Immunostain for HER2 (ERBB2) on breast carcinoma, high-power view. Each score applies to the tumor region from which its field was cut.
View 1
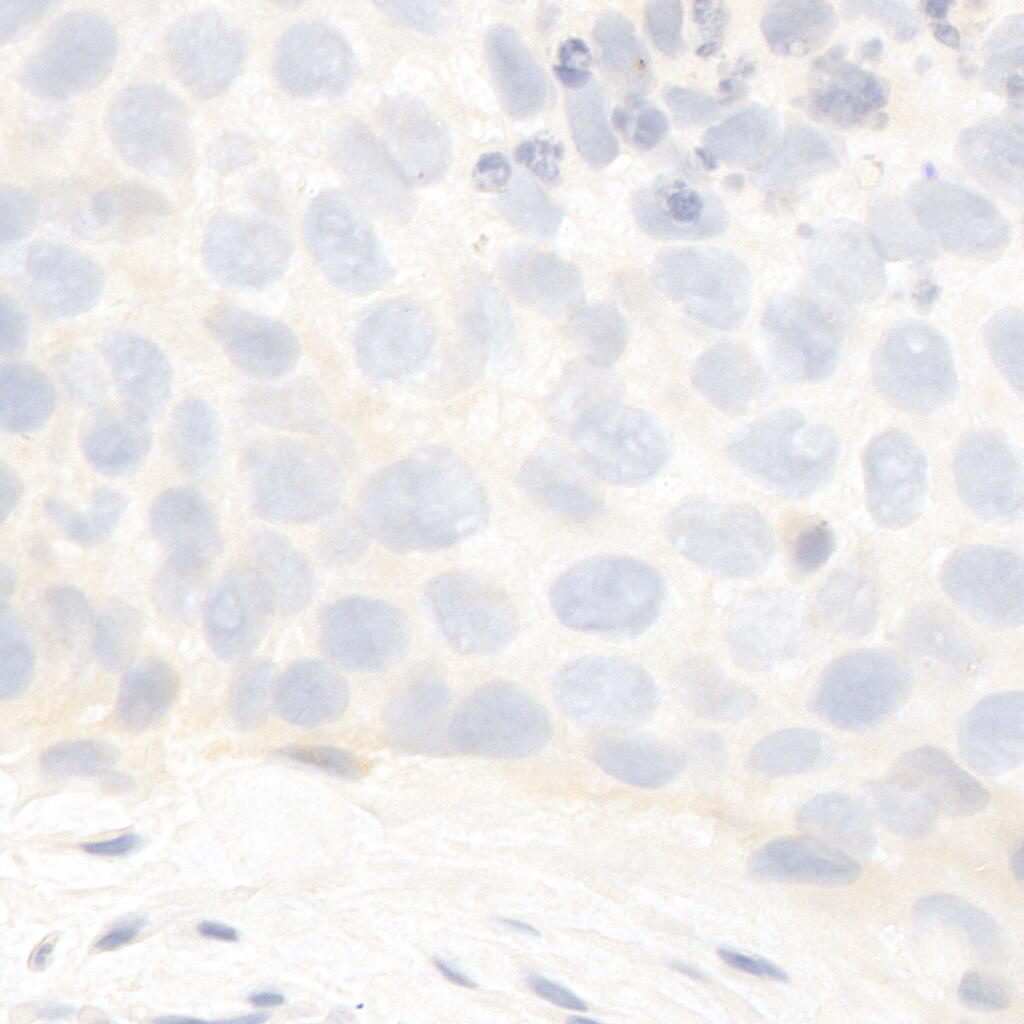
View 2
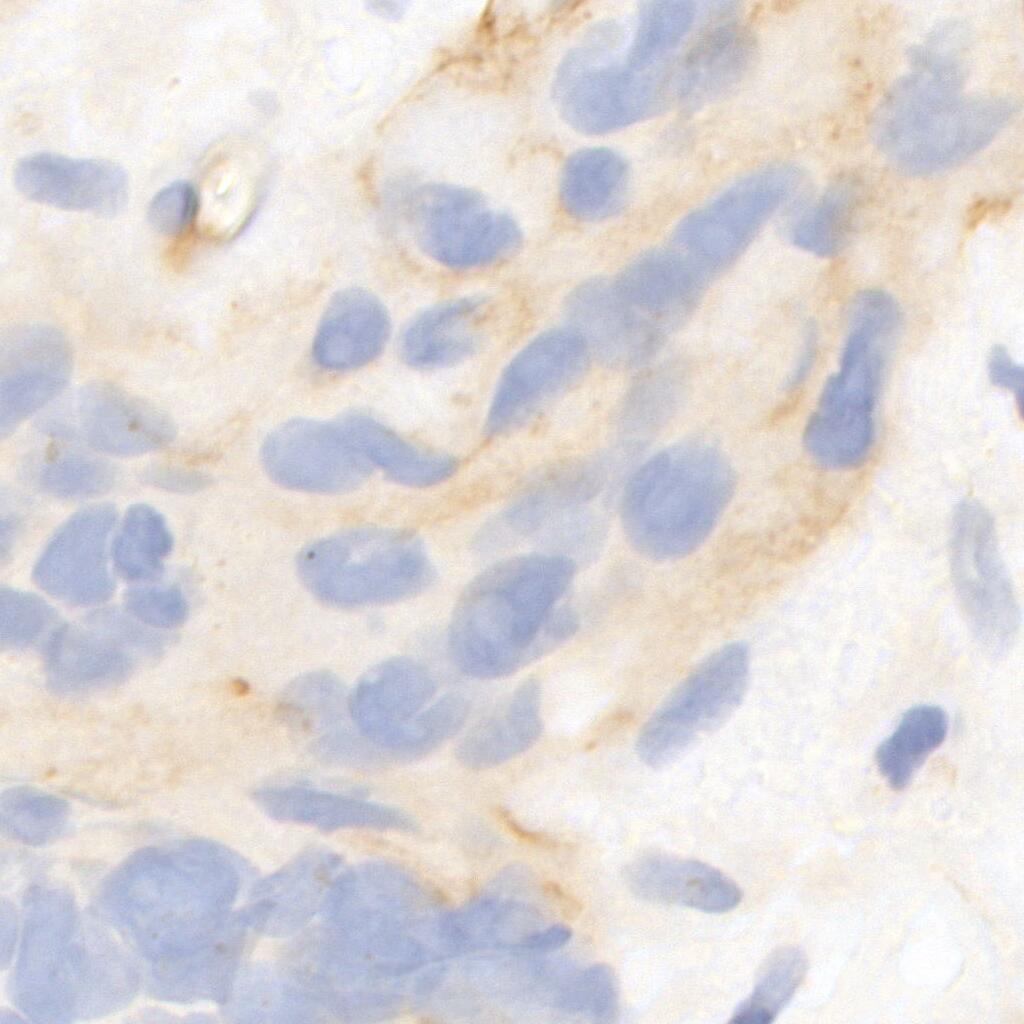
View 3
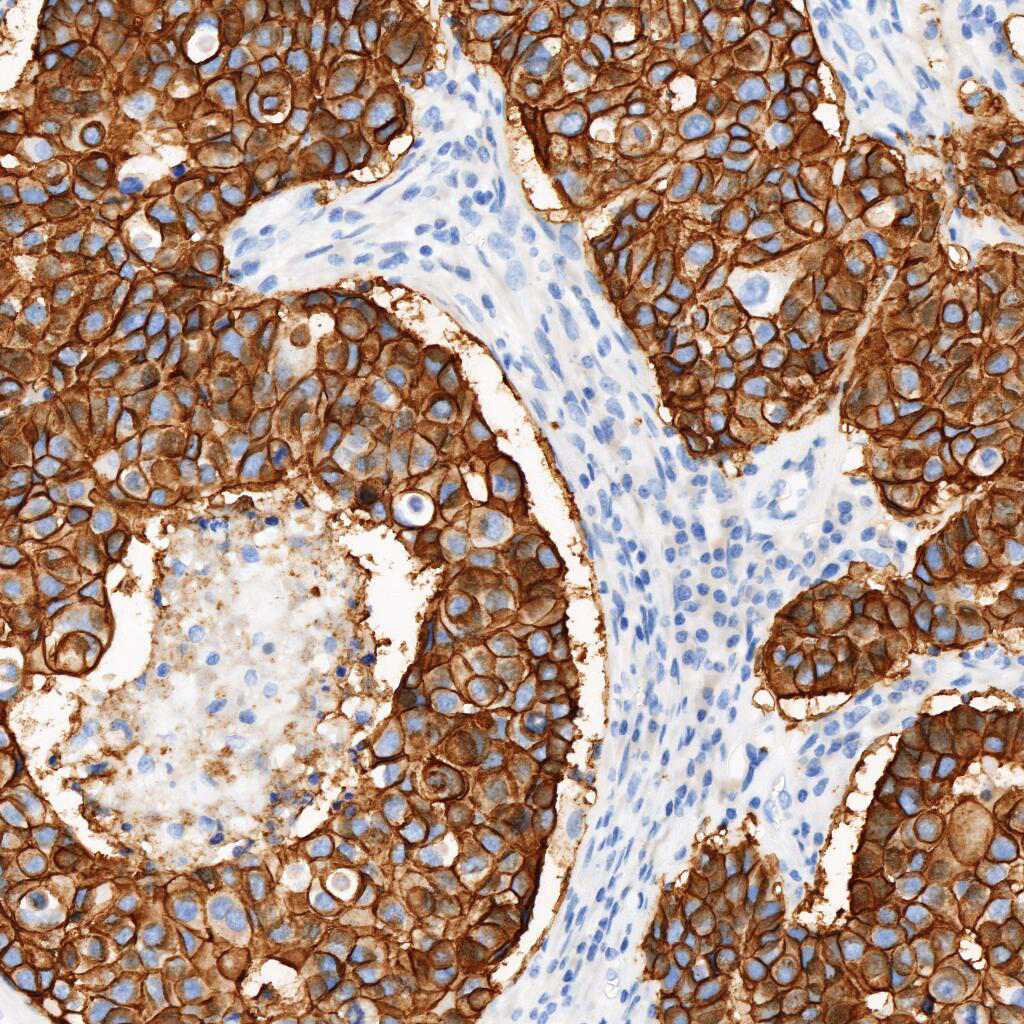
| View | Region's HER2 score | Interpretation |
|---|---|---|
| 1 | 0 | negative |
| 2 | 1+ | negative |
| 3 | 3+ | positive |